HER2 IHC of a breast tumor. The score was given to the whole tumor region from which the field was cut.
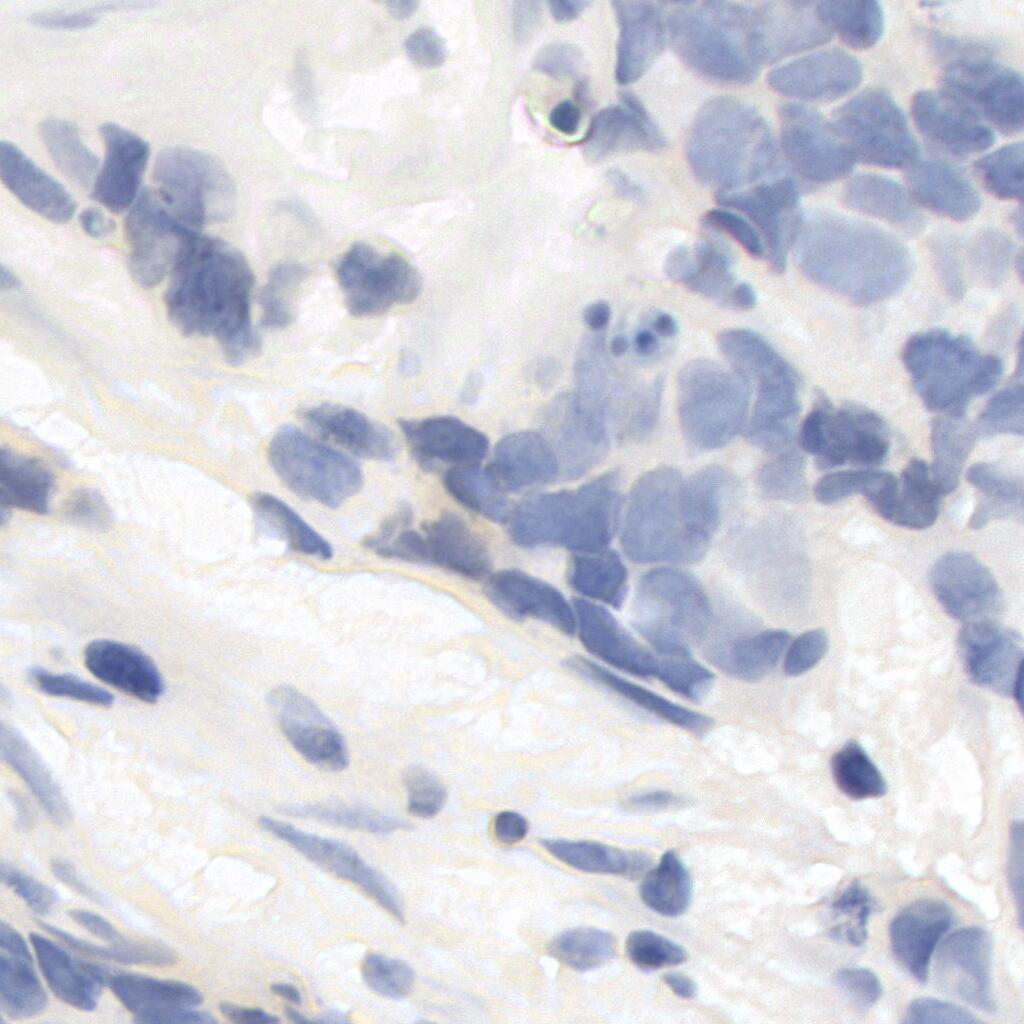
The region scores 0, which is negative.